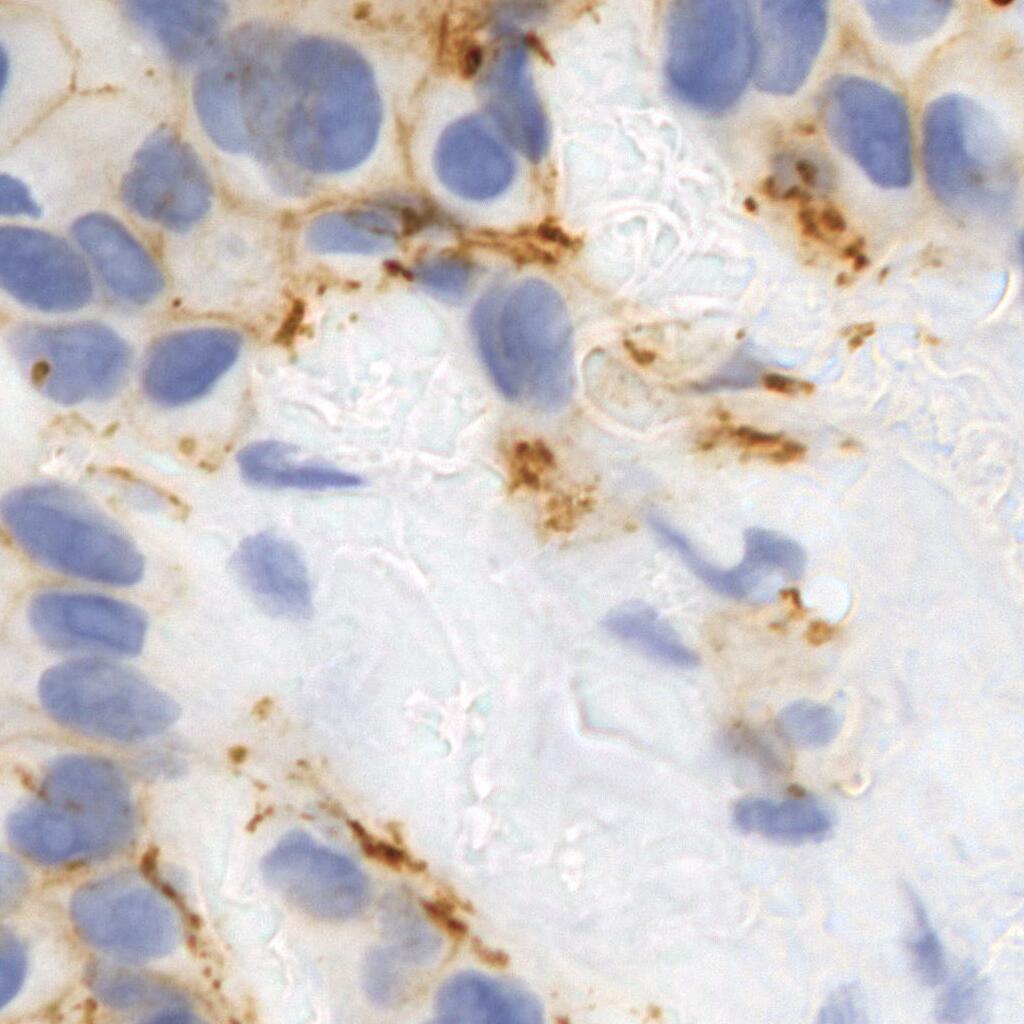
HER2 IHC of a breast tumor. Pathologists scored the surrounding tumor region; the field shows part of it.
The region scores 1+, a score defined as faint or weak, incomplete membrane staining. The result is negative.